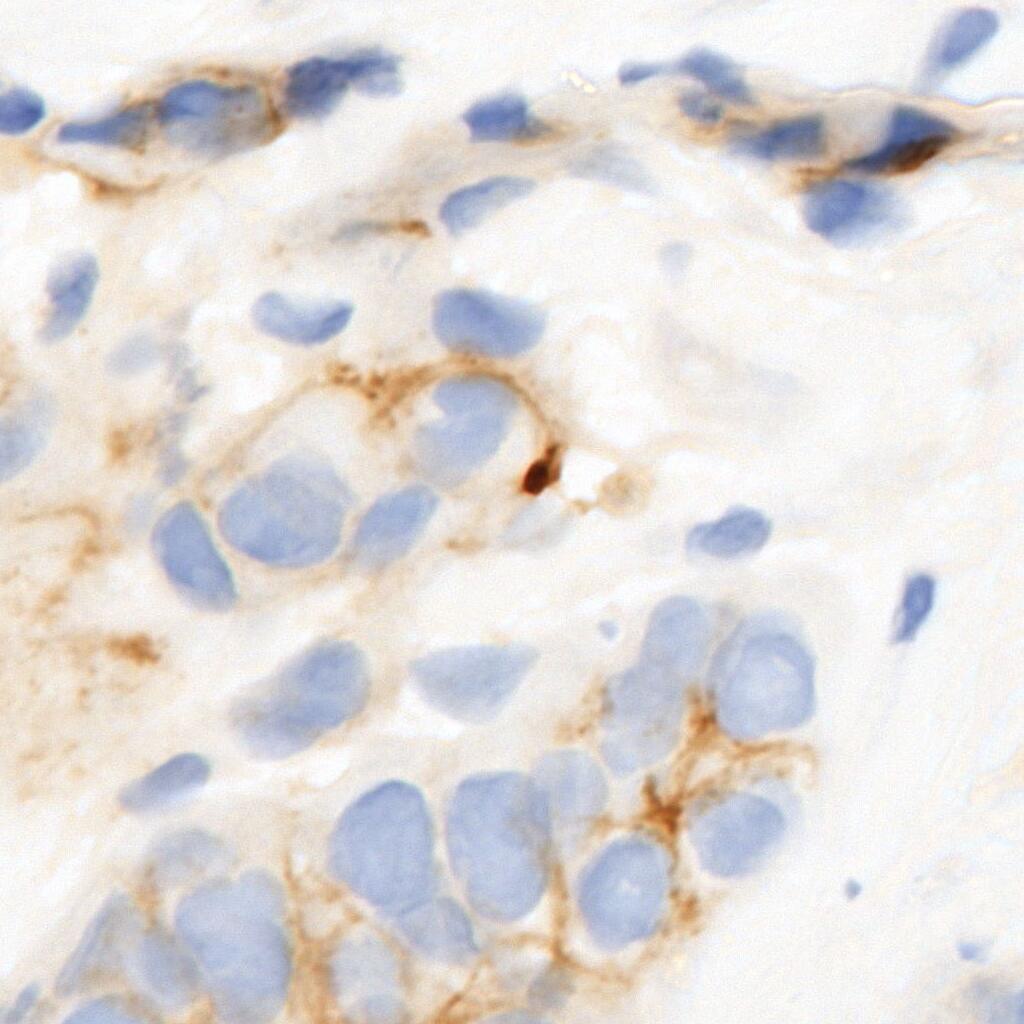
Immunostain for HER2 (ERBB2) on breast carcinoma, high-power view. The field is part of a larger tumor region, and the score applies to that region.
HER2 score of the region: 1+, negative.